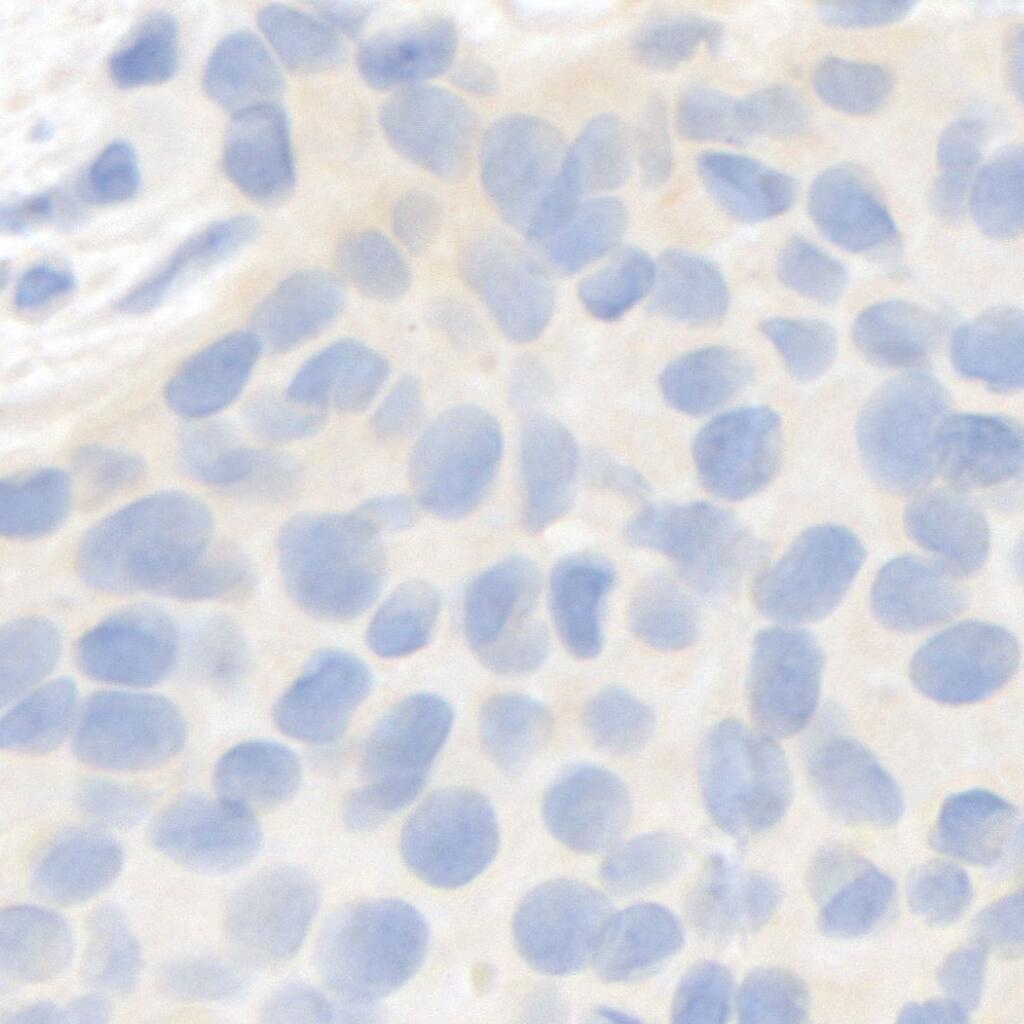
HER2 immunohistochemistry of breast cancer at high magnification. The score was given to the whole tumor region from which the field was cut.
The region scores 0, which is negative.